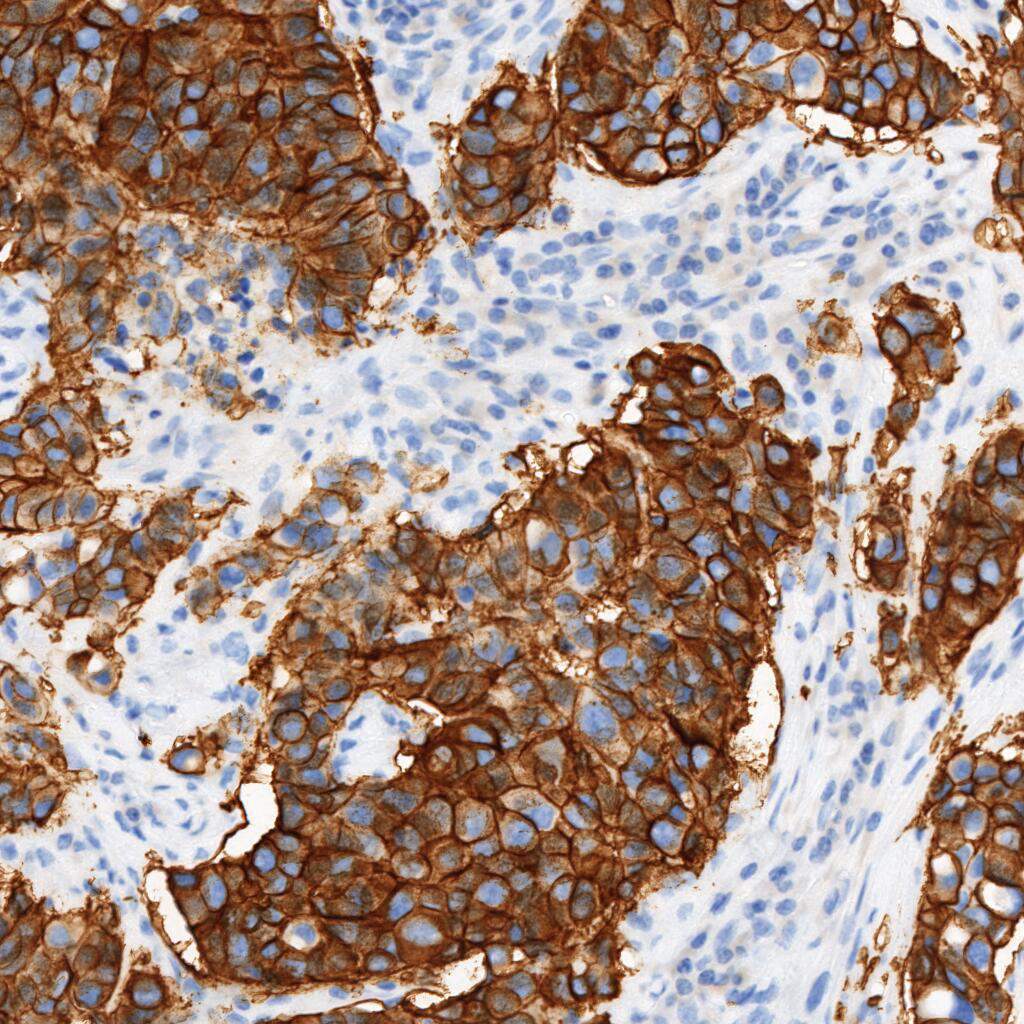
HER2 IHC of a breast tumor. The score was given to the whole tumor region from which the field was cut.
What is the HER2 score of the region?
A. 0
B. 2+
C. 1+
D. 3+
D. 3+